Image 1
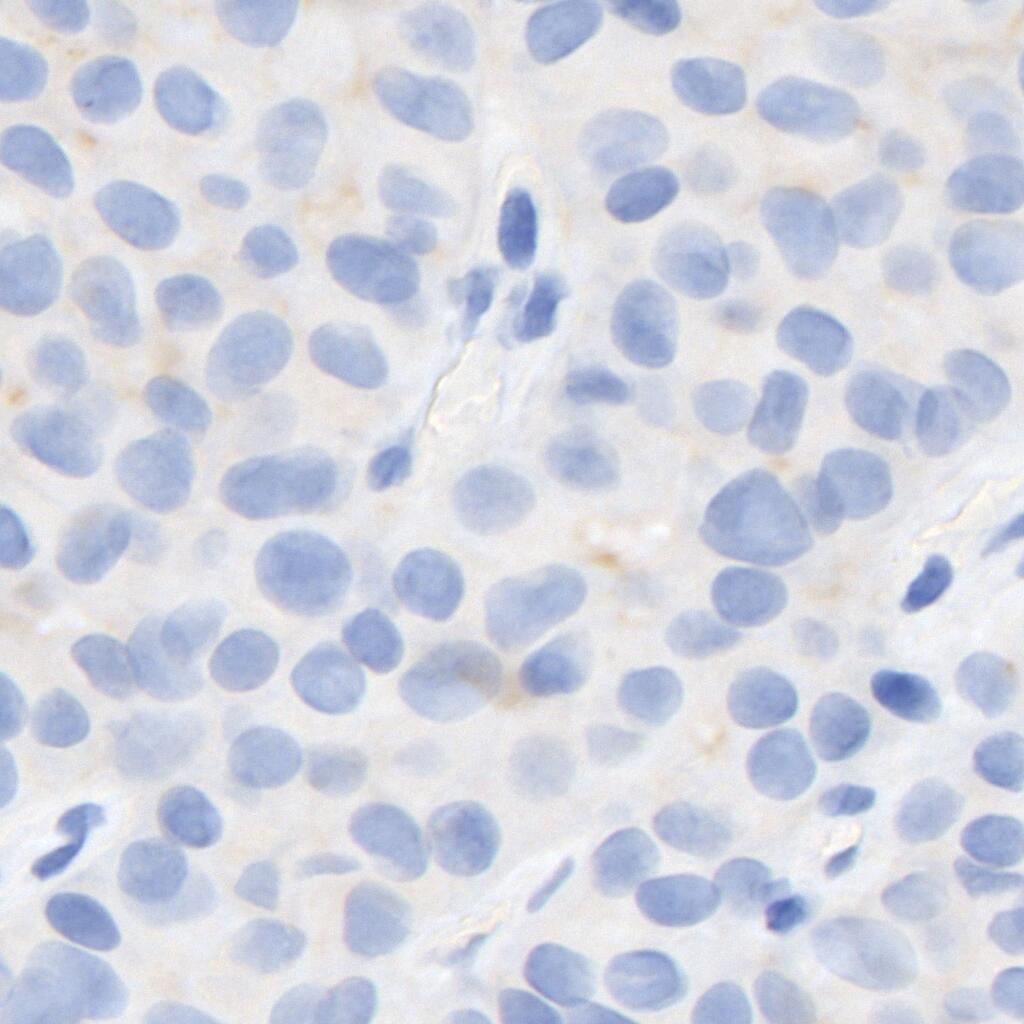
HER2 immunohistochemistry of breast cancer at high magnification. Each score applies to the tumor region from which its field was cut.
The region is negative for HER2 by immunohistochemistry (score 0).
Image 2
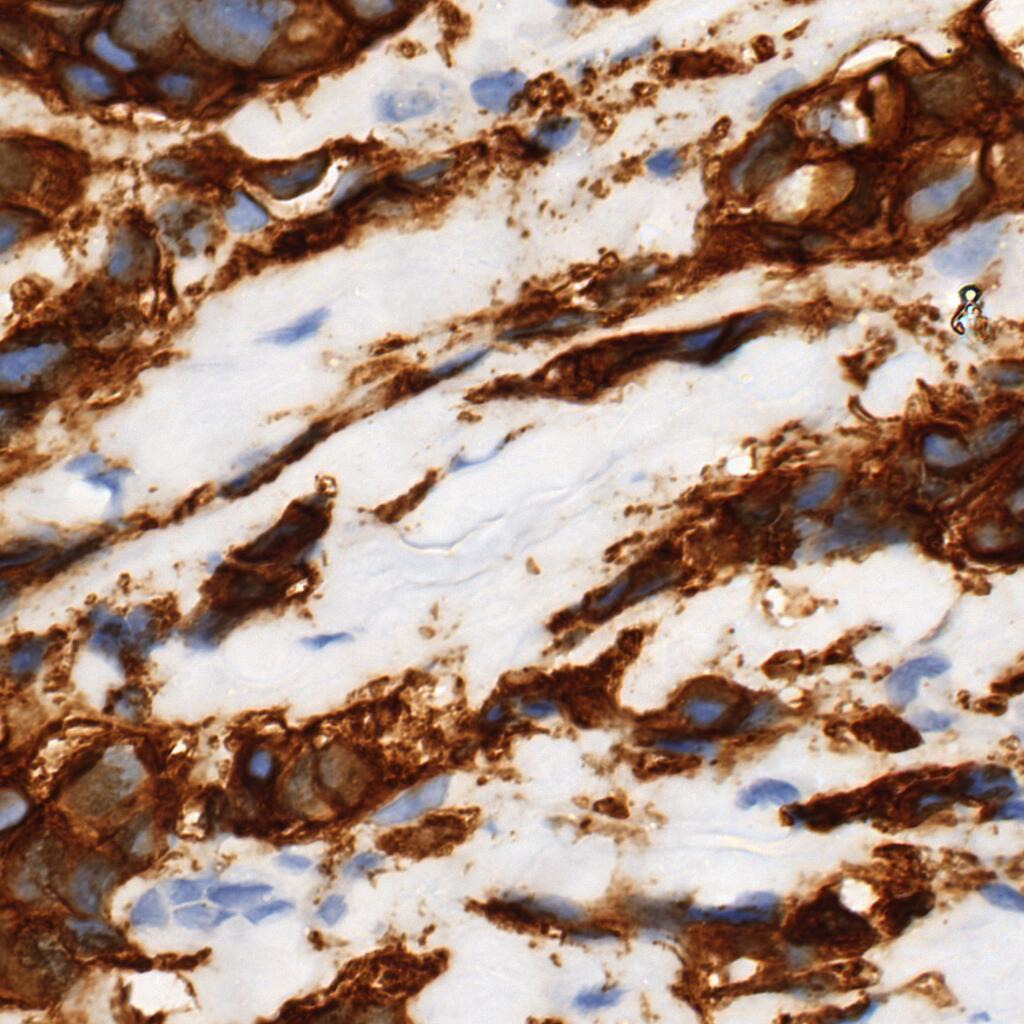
IHC score of the tumor region: 3+ (positive).
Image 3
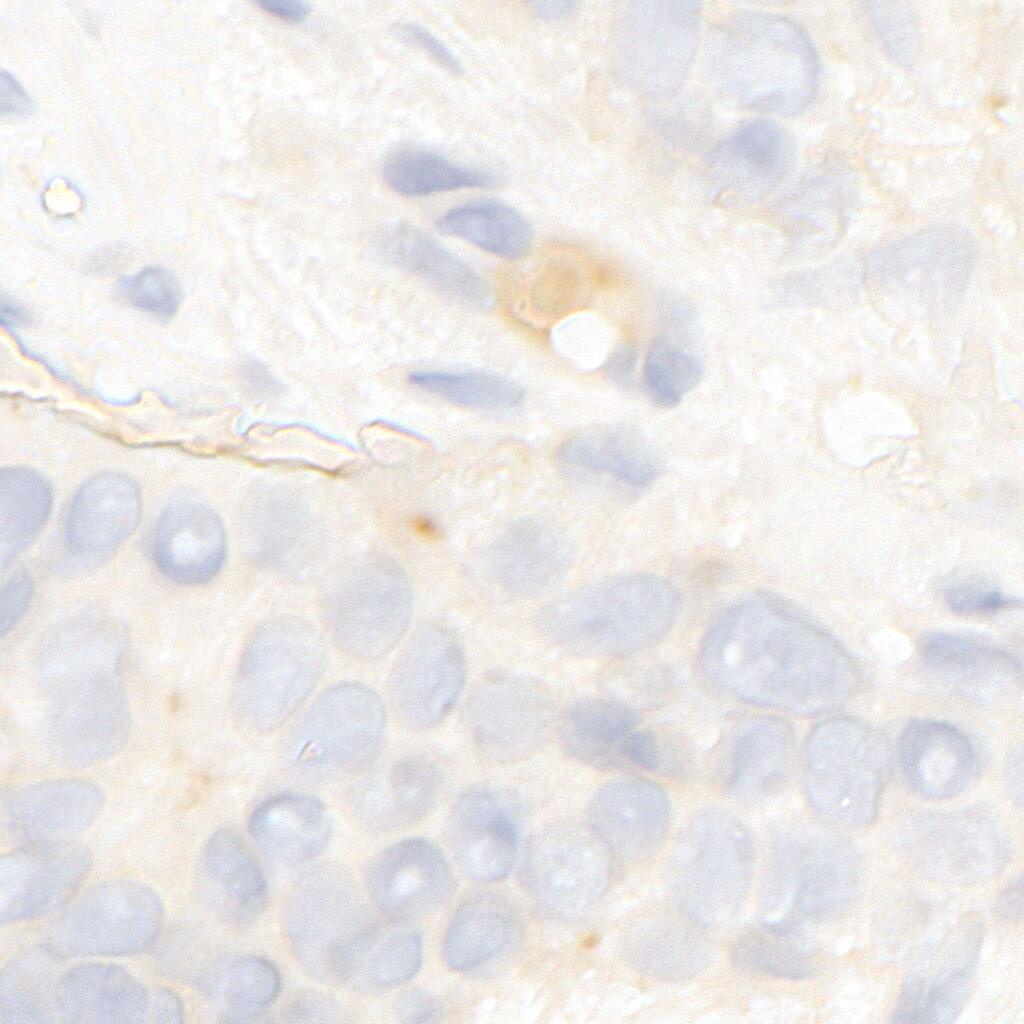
HER2 score of the region: 0, negative.
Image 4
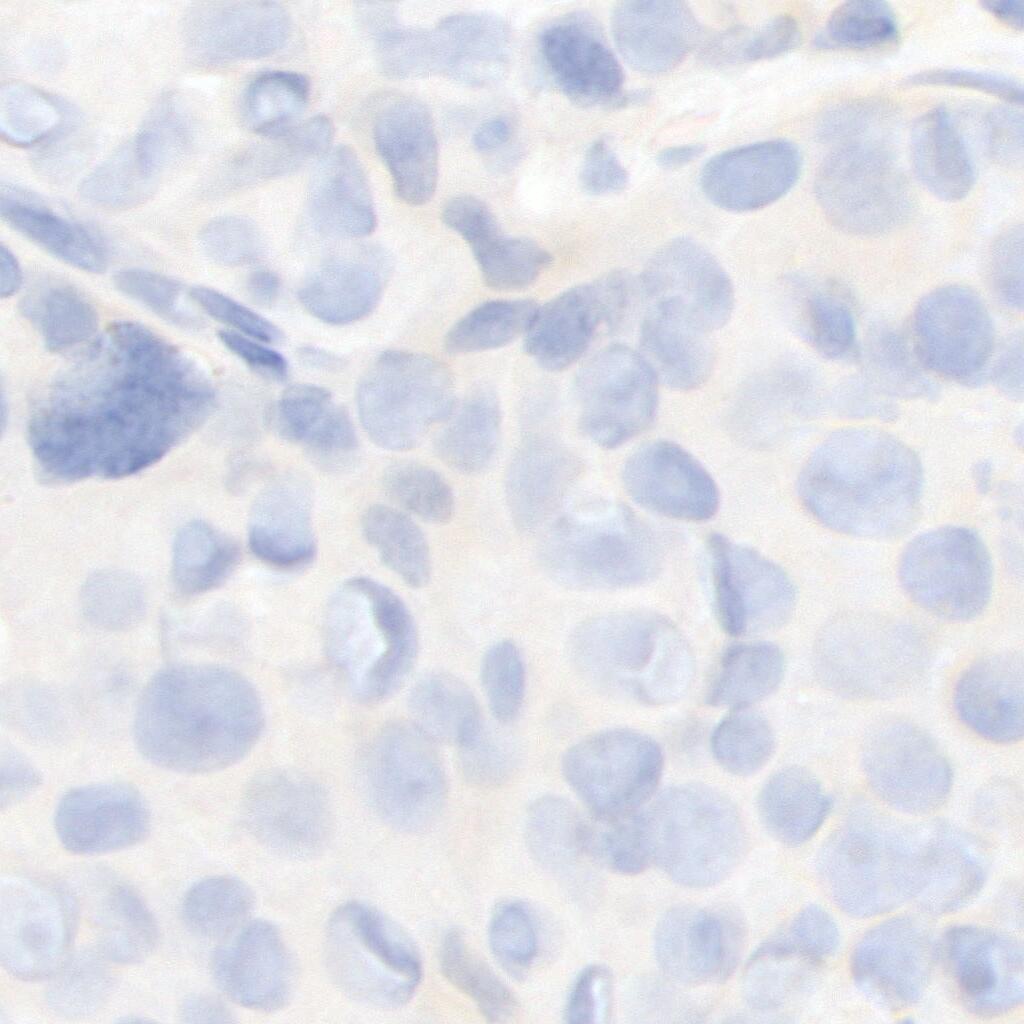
HER2 score of the region: 0 (negative).